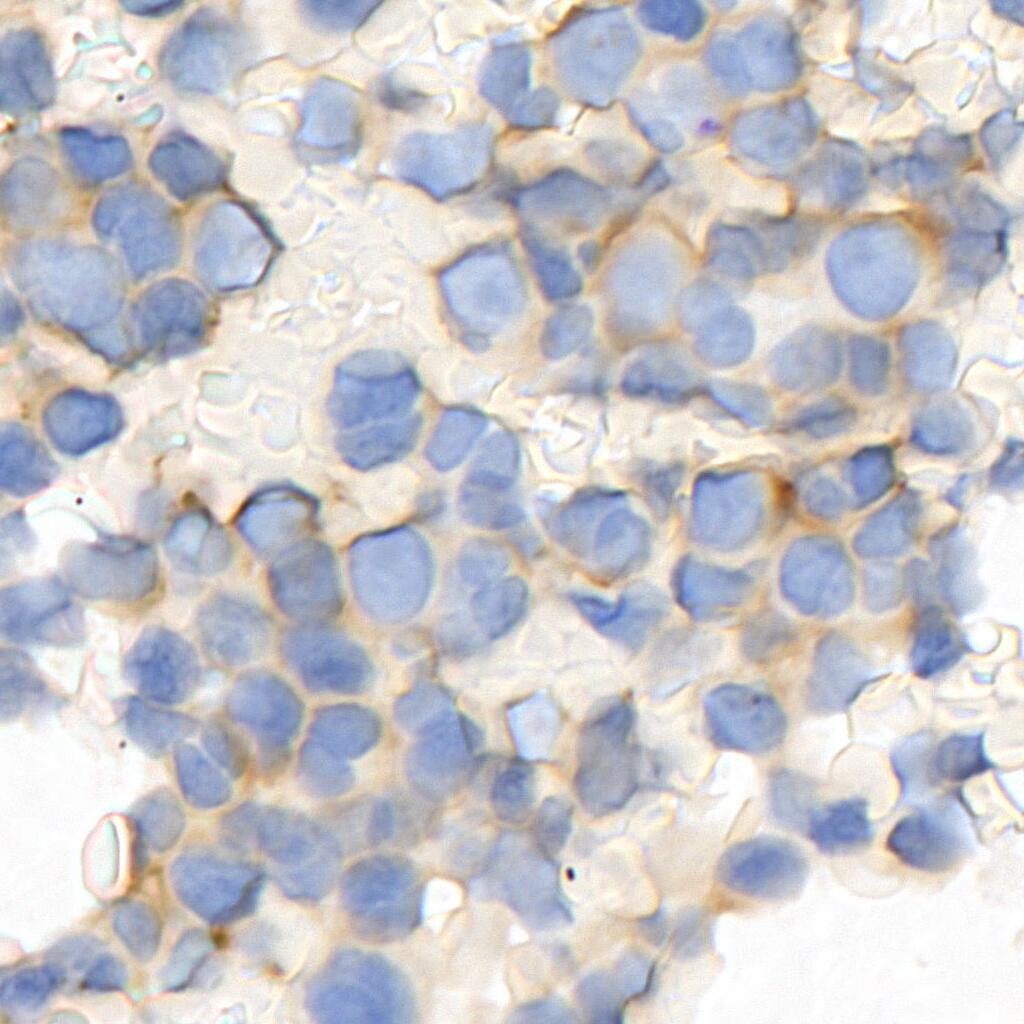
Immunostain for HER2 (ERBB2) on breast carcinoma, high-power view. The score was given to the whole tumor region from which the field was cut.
IHC score of the tumor region: 1+, negative. This score means faint or weak, incomplete membrane staining. One field does not decide a patient's score, which is read over all tumor cells in the specimen.